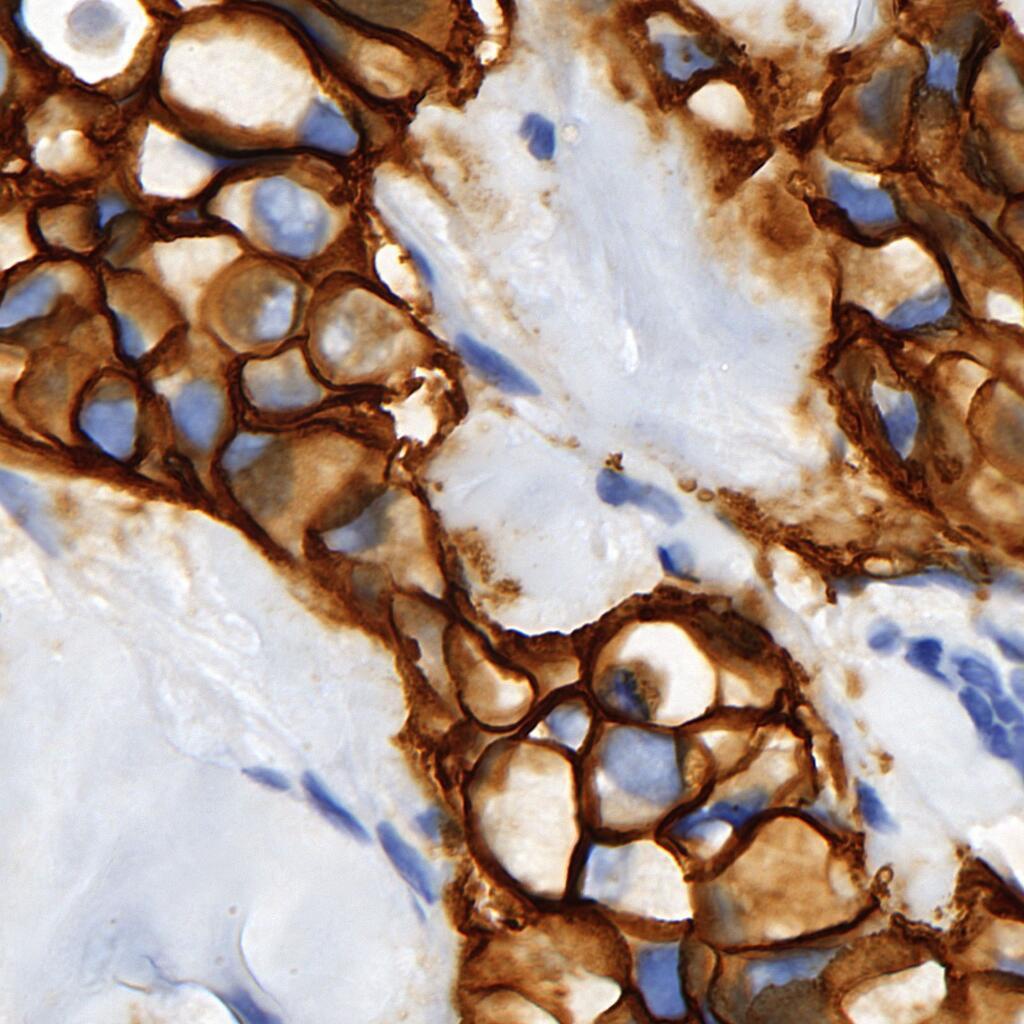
HER2 immunohistochemistry of breast cancer at high magnification.
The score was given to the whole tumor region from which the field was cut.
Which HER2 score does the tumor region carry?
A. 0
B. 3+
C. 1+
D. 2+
B. 3+